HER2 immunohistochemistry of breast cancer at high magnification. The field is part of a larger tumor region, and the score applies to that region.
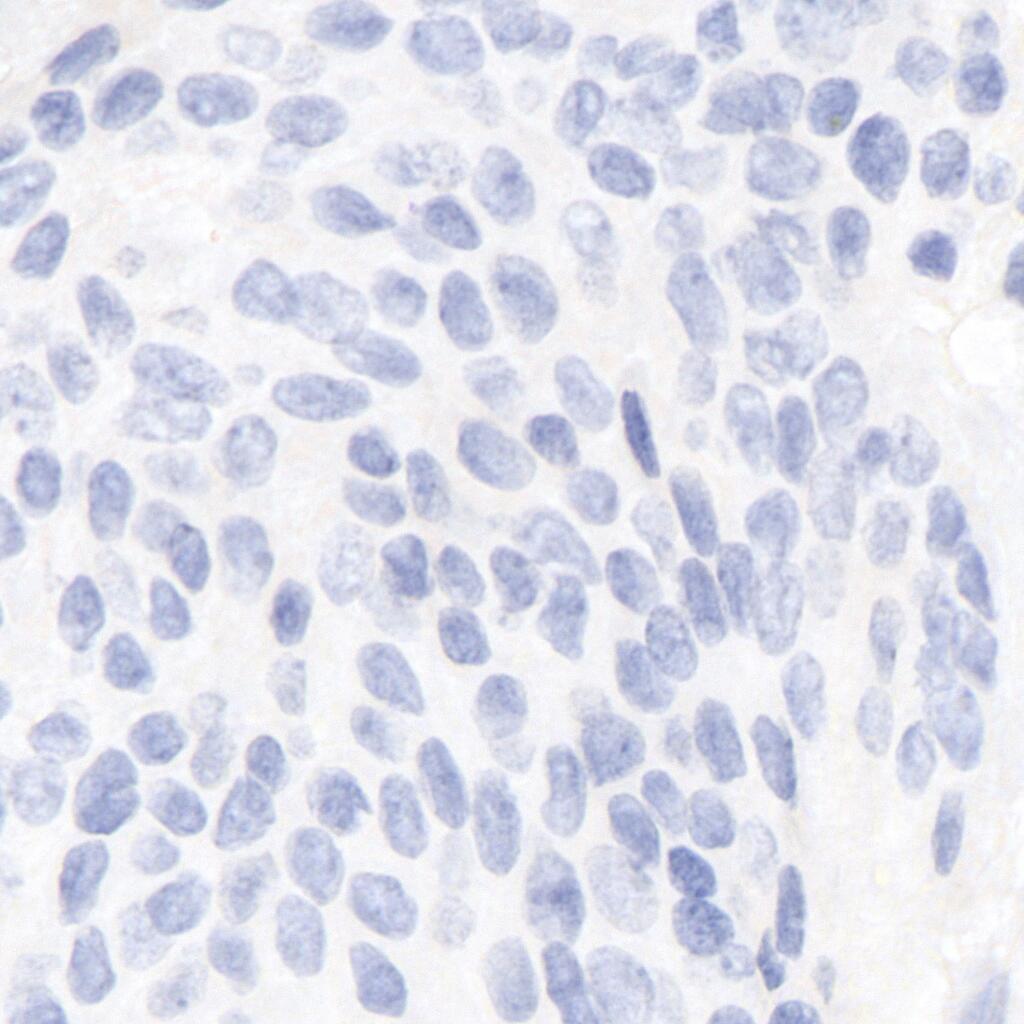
{"region_her2_score": "0", "interpretation": "negative"}